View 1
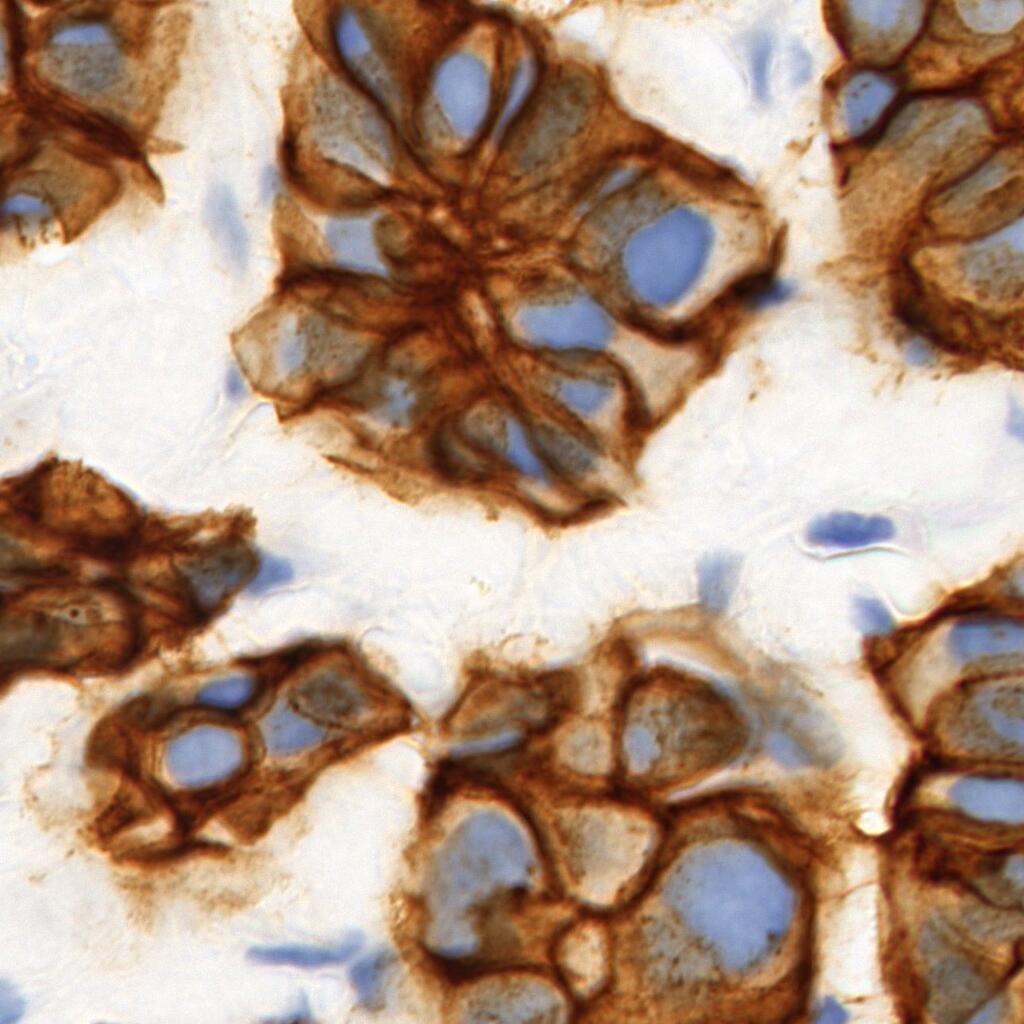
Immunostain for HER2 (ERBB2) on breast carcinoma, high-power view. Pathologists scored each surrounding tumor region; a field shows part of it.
{"region_her2_ihc_score": "3+", "interpretation": "positive"}
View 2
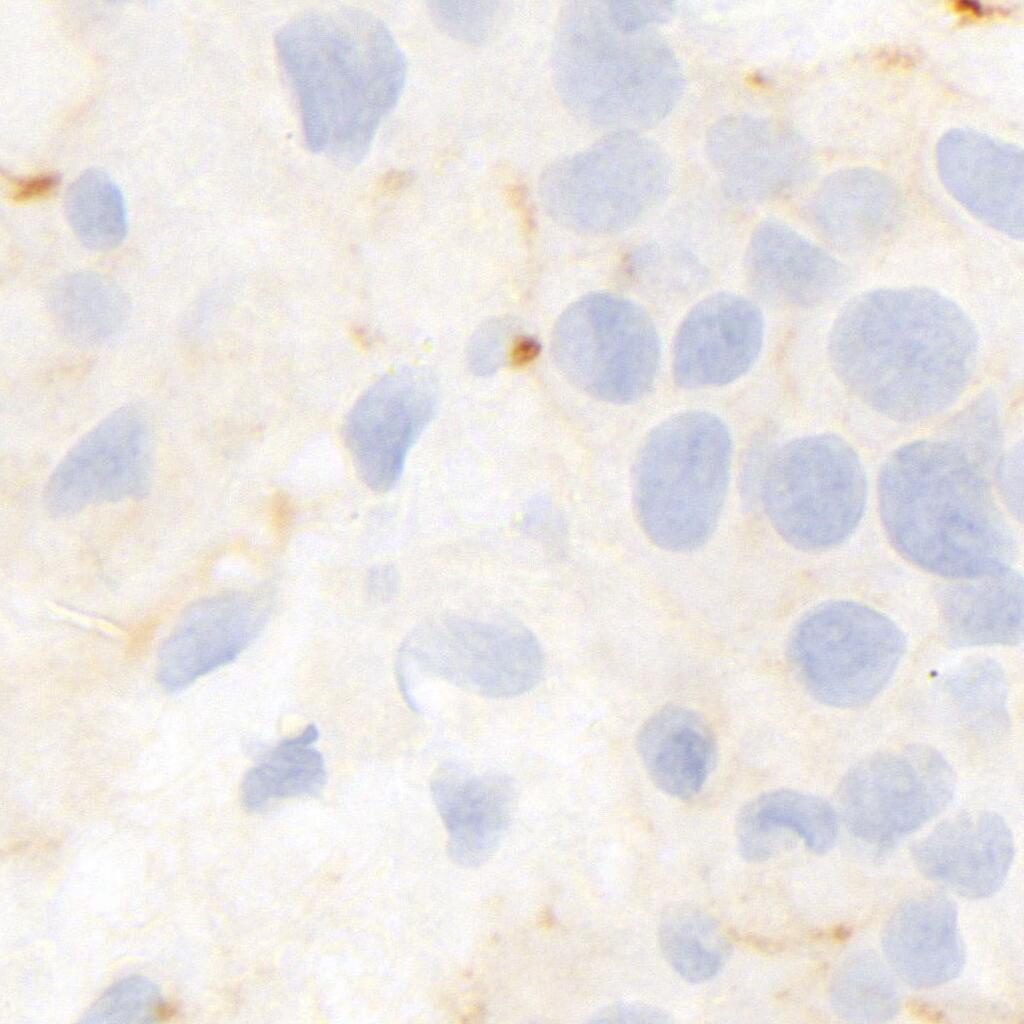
{"region_her2_ihc_score": "1+", "interpretation": "negative"}